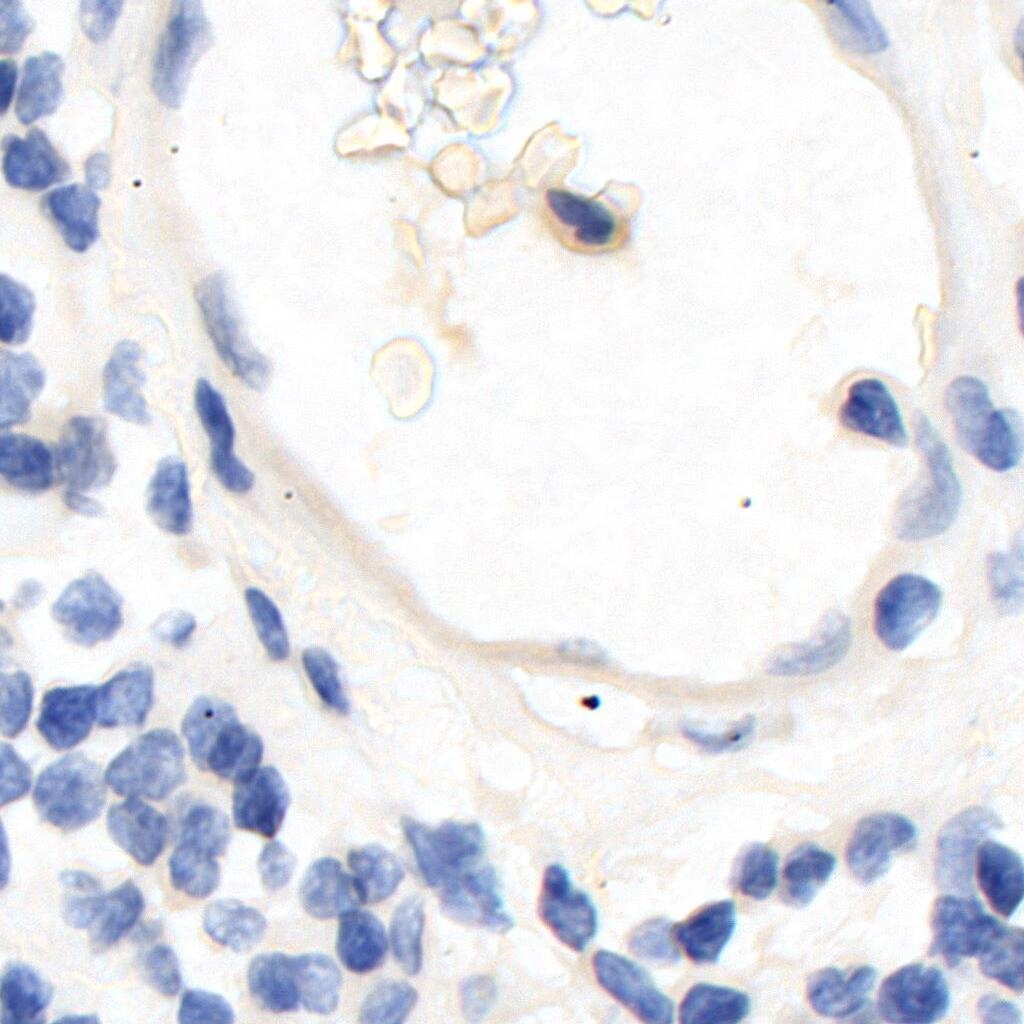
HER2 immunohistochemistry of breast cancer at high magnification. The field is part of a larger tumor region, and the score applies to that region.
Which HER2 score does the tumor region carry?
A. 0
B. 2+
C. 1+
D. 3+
A. 0